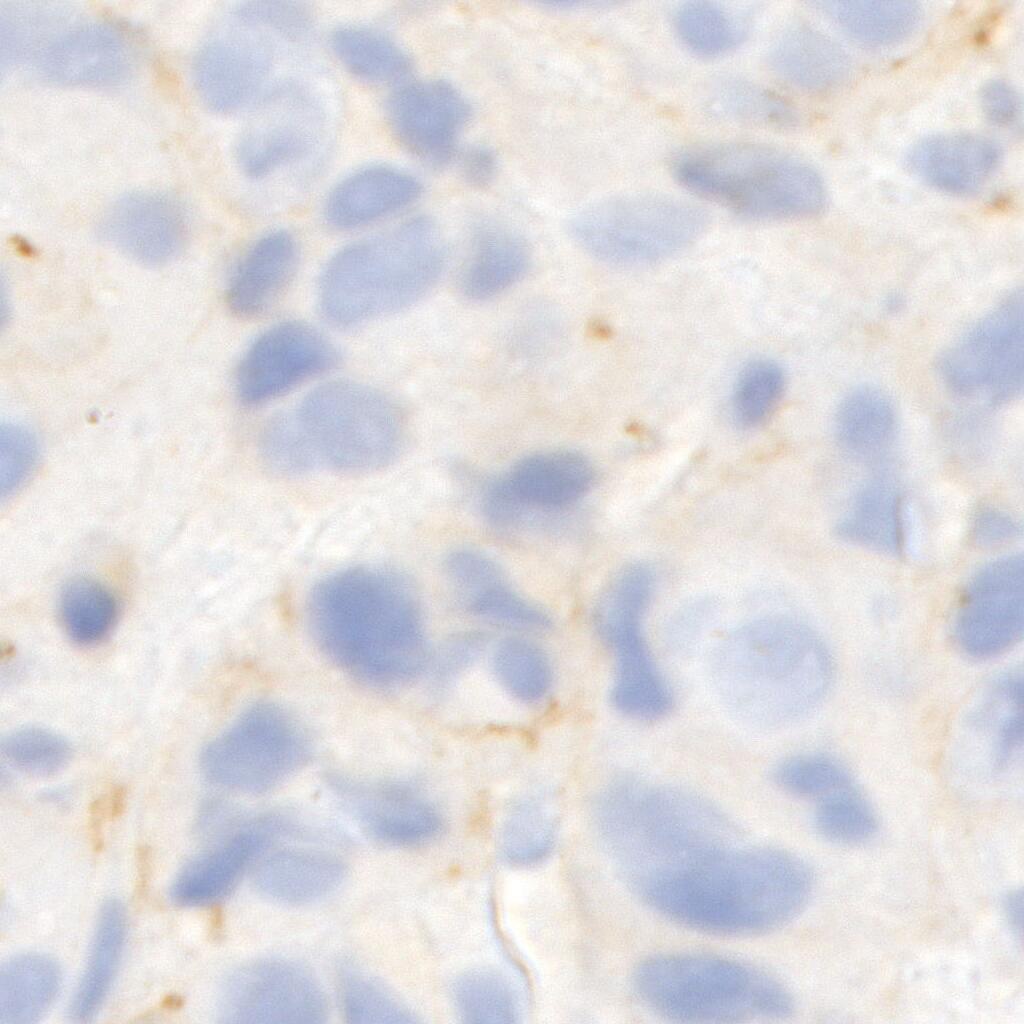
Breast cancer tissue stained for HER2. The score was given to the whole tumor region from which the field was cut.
The region scores 1+, which is negative.